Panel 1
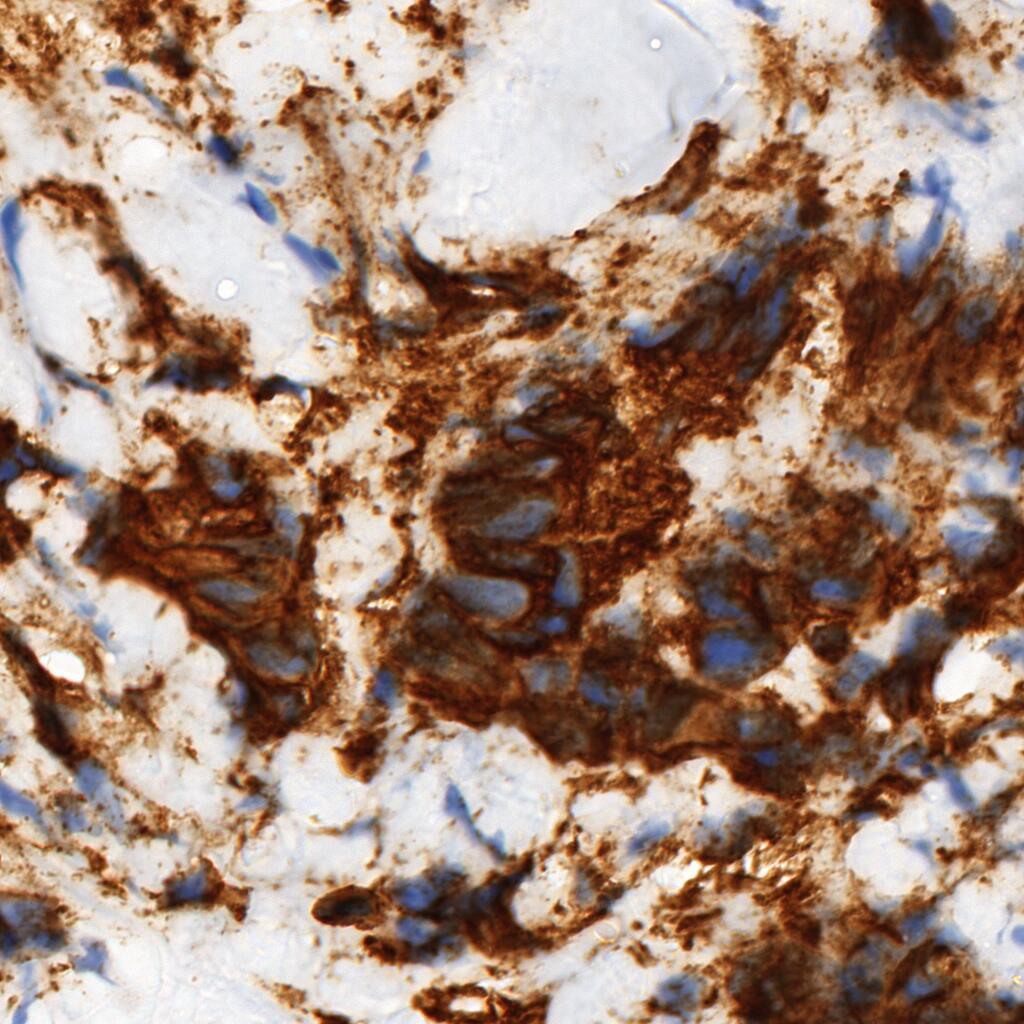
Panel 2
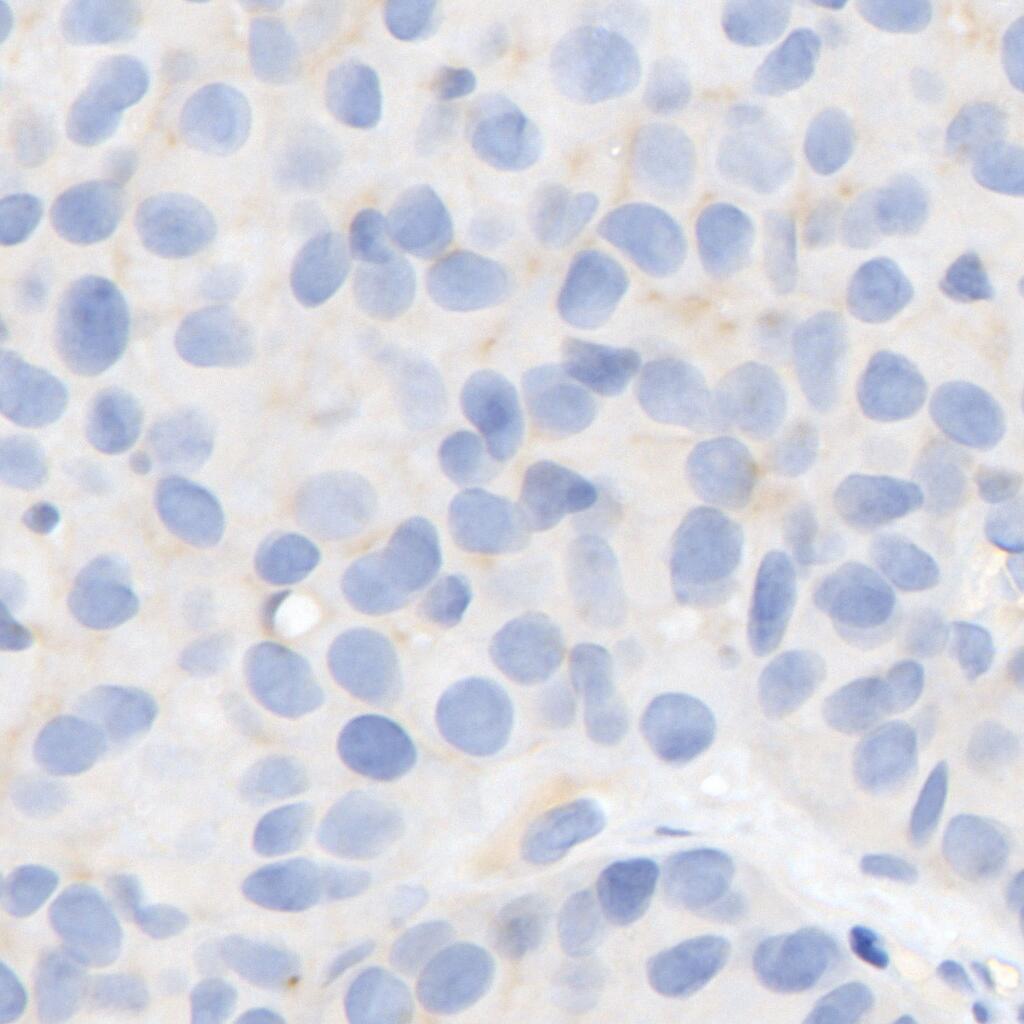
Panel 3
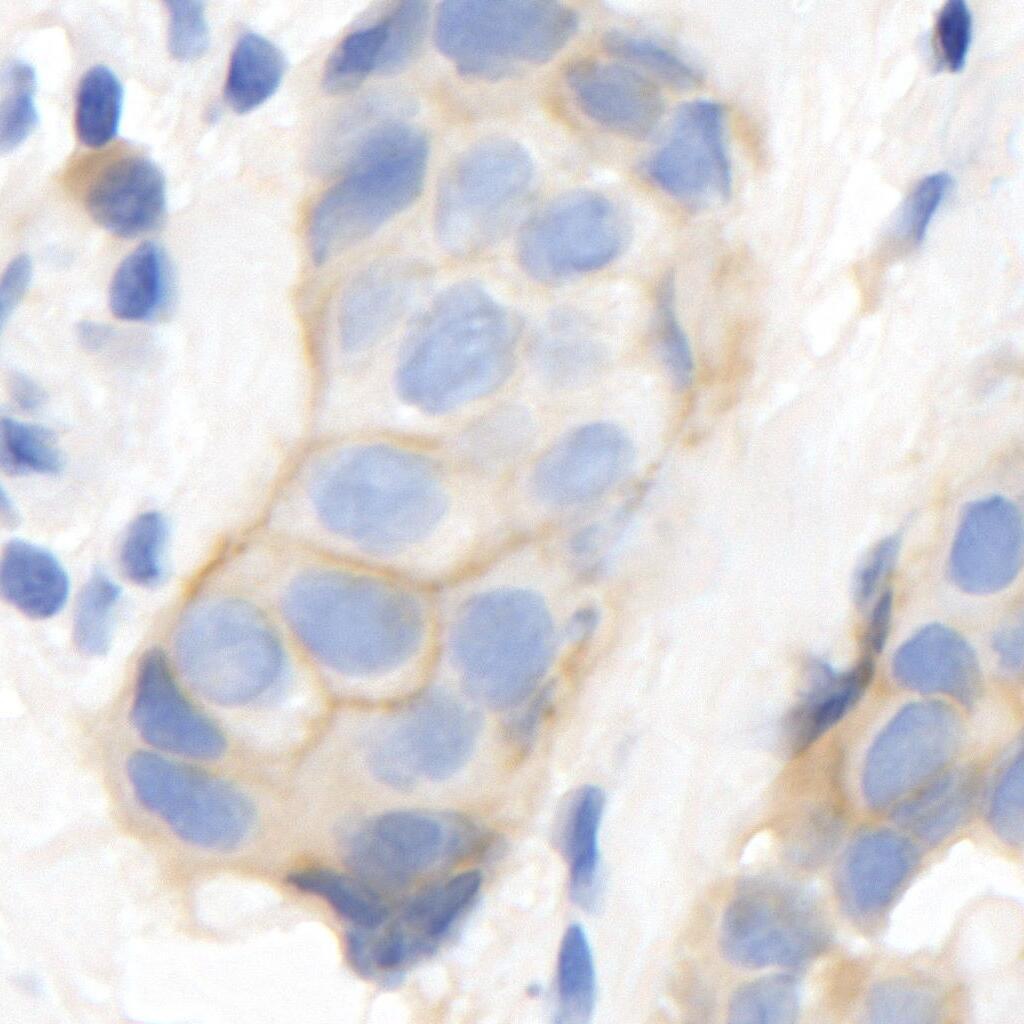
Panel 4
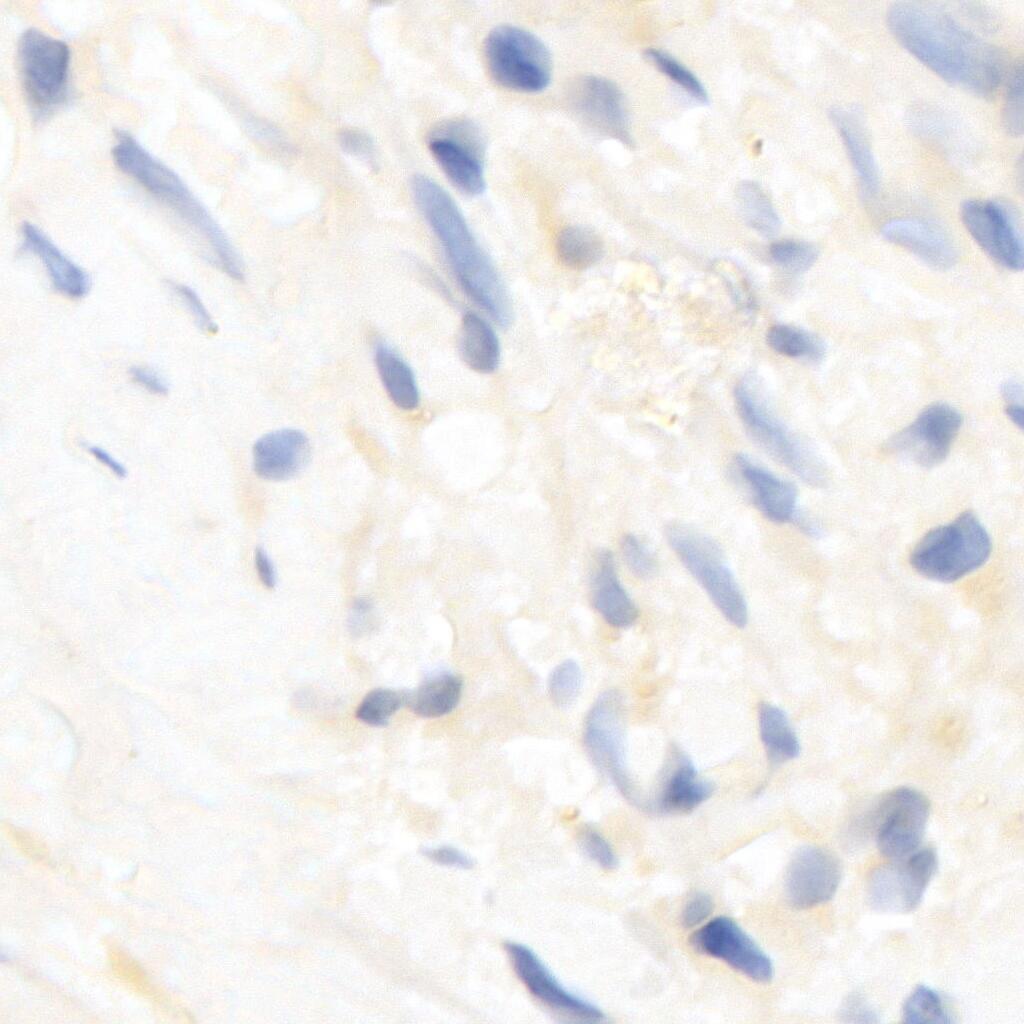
Breast cancer tissue stained for HER2.
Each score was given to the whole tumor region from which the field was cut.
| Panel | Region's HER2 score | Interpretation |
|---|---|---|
| 1 | 3+ | positive |
| 2 | 0 | negative |
| 3 | 1+ | negative |
| 4 | 0 | negative |